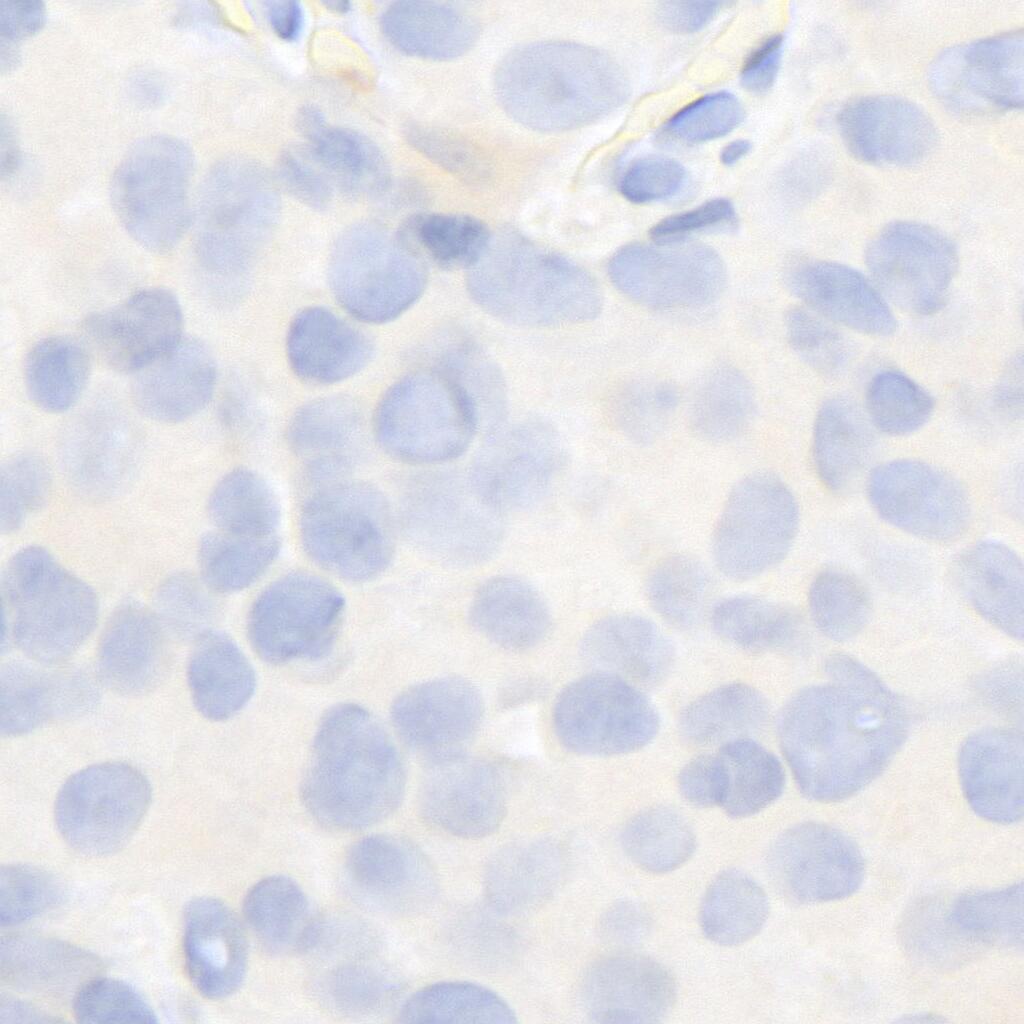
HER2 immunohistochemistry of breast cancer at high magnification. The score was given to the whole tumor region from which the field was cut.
IHC score of the tumor region: 0
Interpretation: negative